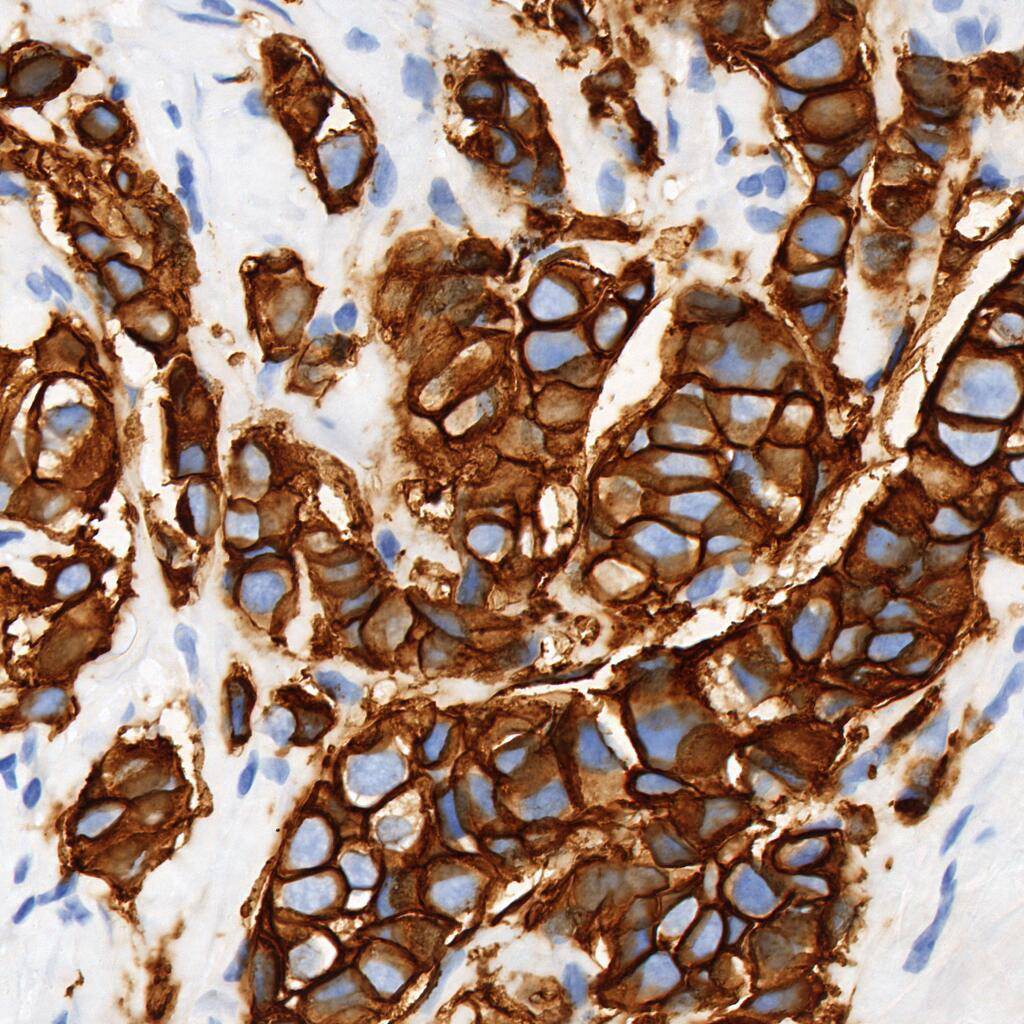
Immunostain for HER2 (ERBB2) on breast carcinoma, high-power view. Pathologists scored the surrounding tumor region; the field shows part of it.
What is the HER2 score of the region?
The region is positive for HER2 by immunohistochemistry (score 3+).